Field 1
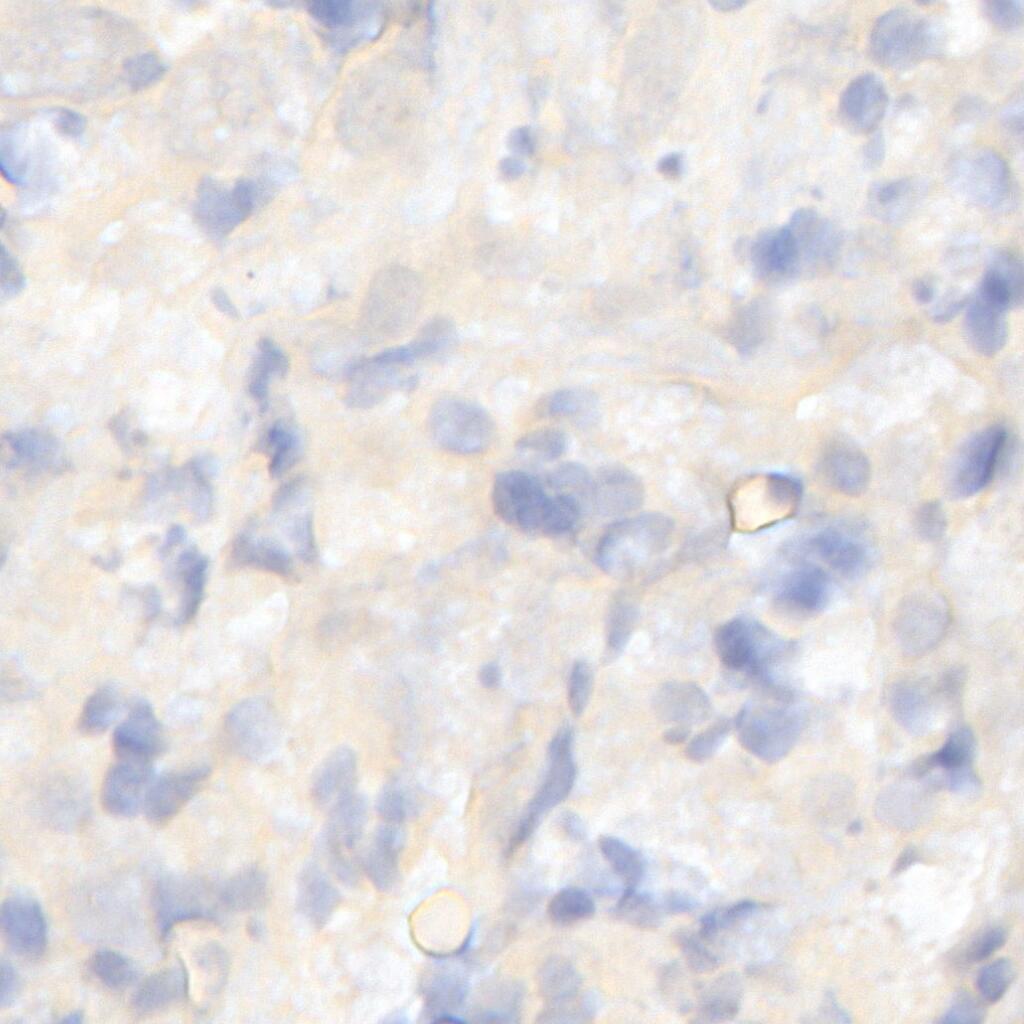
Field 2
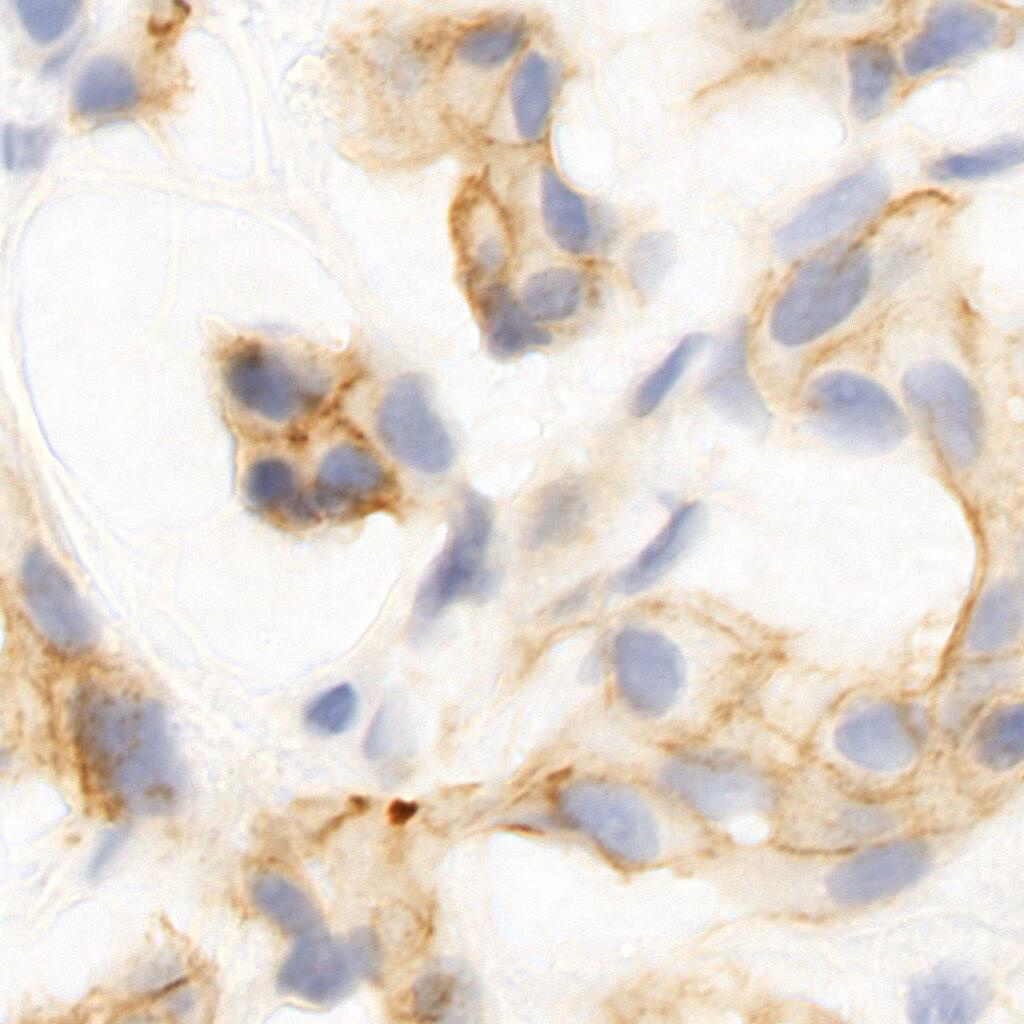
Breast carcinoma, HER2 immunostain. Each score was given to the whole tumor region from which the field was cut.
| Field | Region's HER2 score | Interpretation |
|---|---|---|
| 1 | 0 | negative |
| 2 | 1+ | negative |